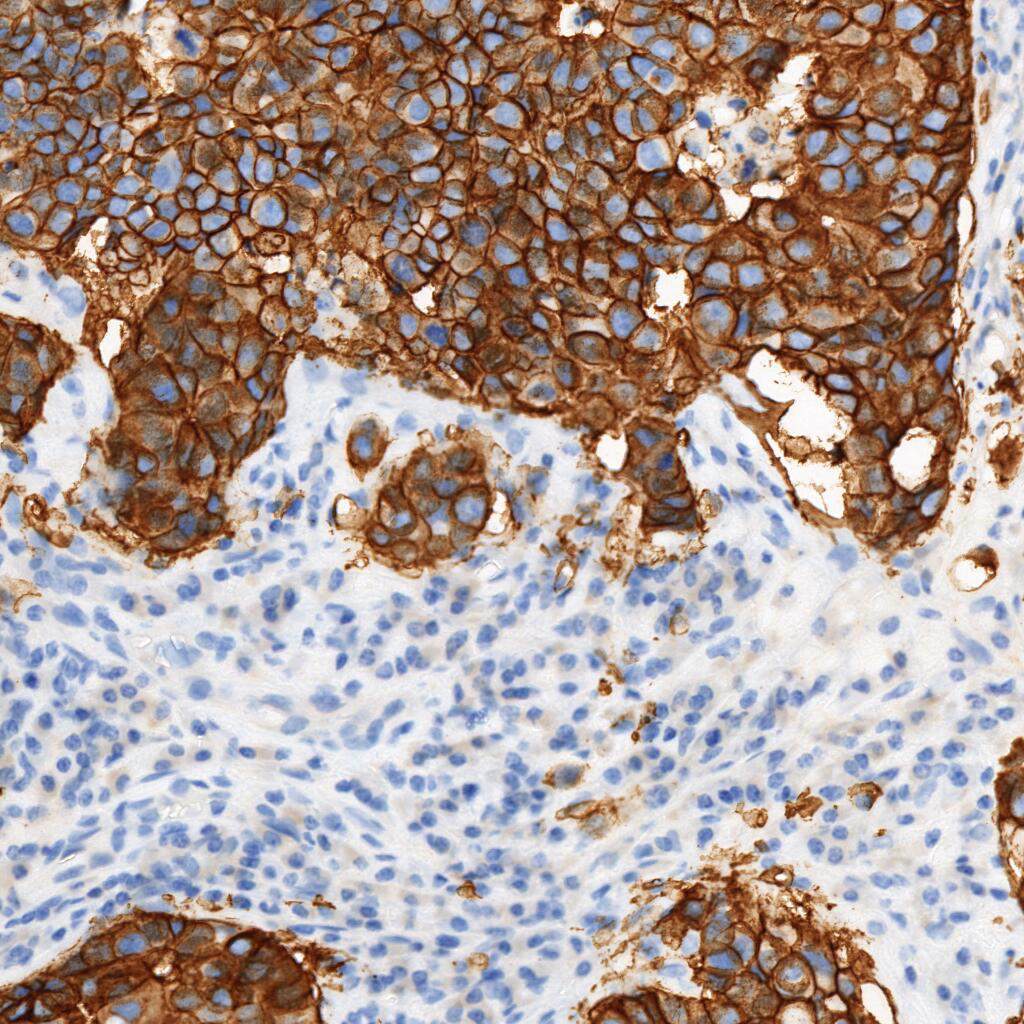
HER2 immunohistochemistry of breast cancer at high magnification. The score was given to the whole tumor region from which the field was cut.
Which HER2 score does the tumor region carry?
Region's HER2 IHC score: 3+ (positive). A patient's HER2 score is read over the whole tumor, not one field.